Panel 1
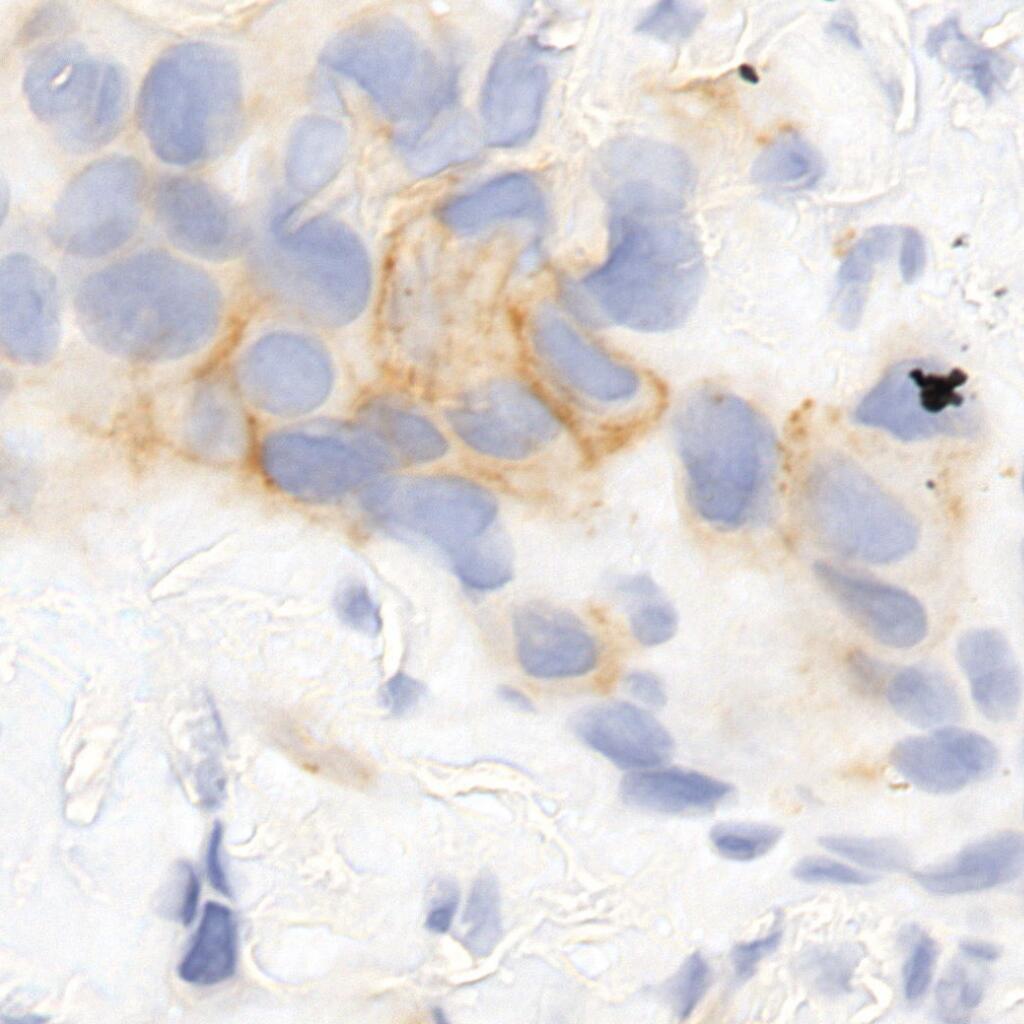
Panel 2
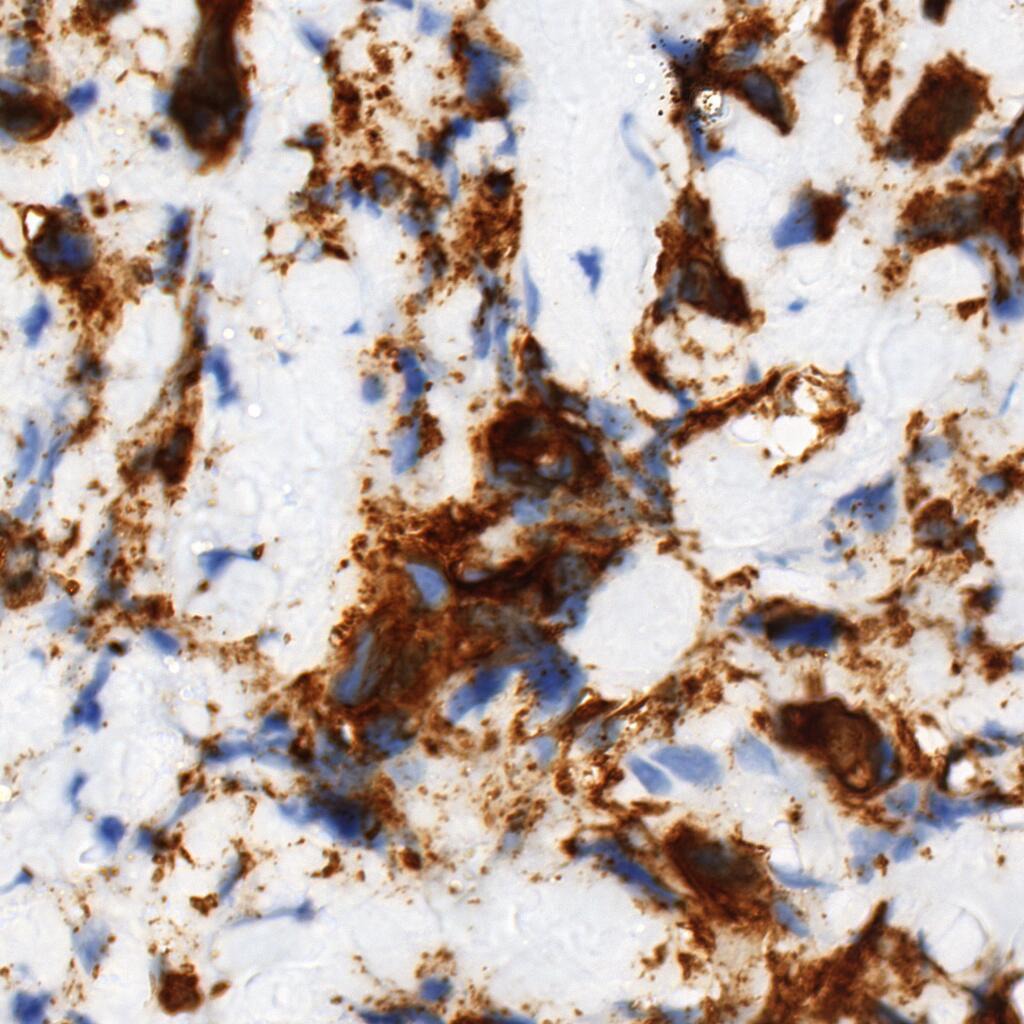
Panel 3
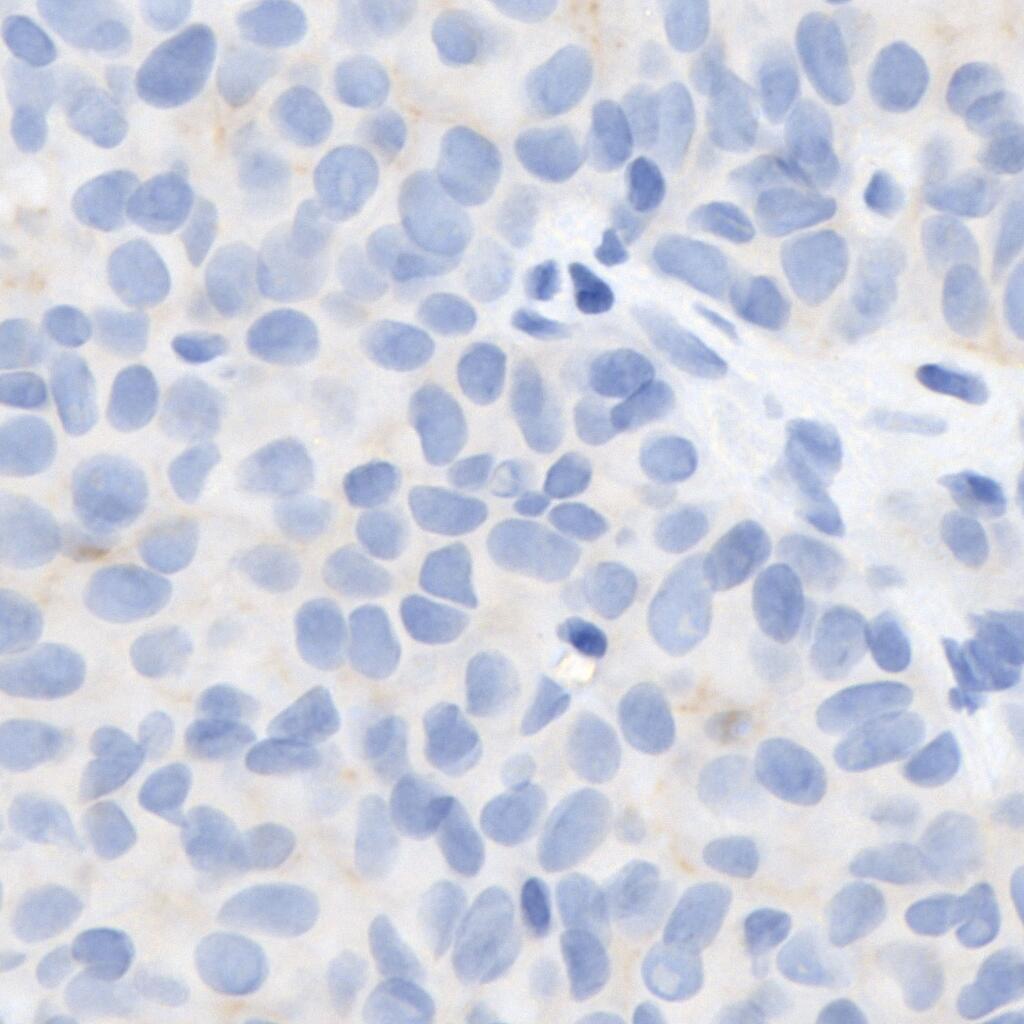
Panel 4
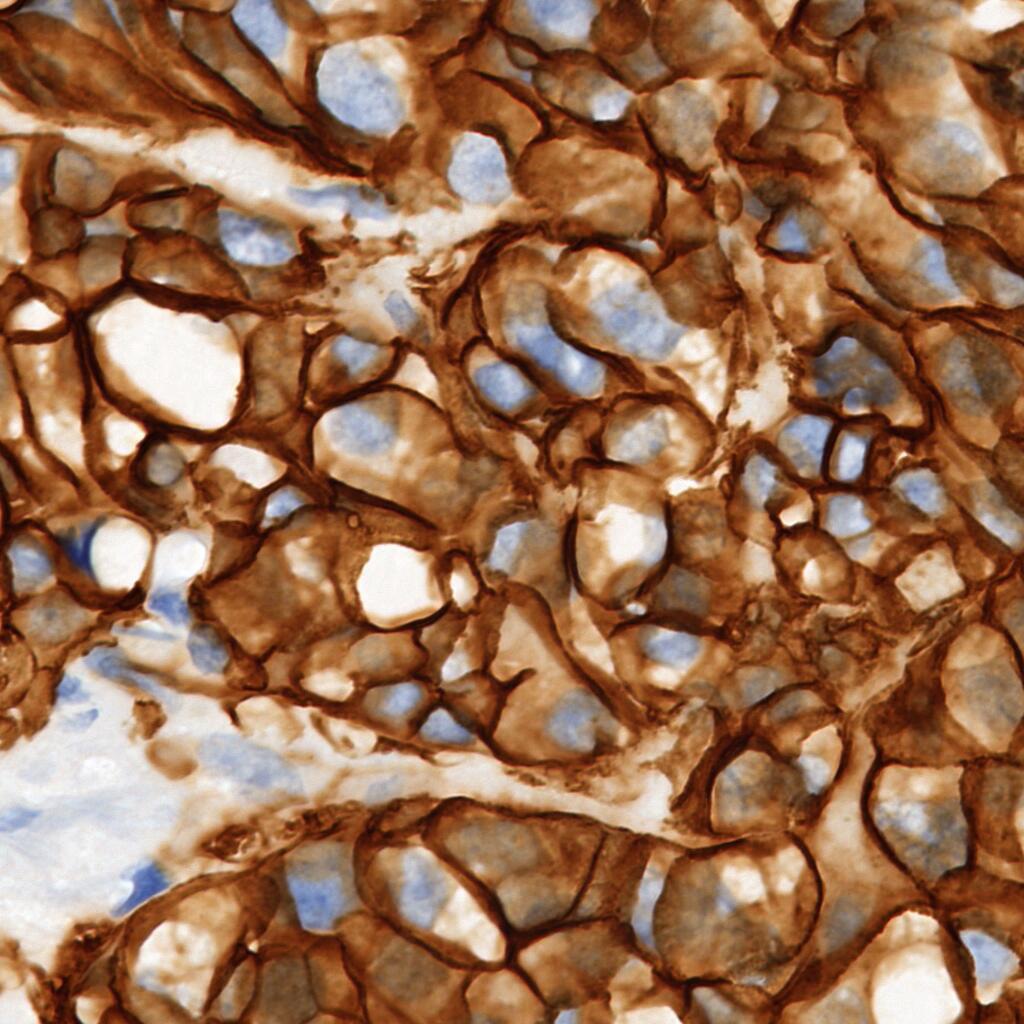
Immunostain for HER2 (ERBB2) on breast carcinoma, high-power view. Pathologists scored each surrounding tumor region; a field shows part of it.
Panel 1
HER2 score of the region: 1+
Interpretation: negative
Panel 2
IHC score of the tumor region: 3+
Interpretation: positive
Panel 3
IHC score of the tumor region: 0
Interpretation: negative
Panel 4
IHC score of the tumor region: 3+
Interpretation: positive